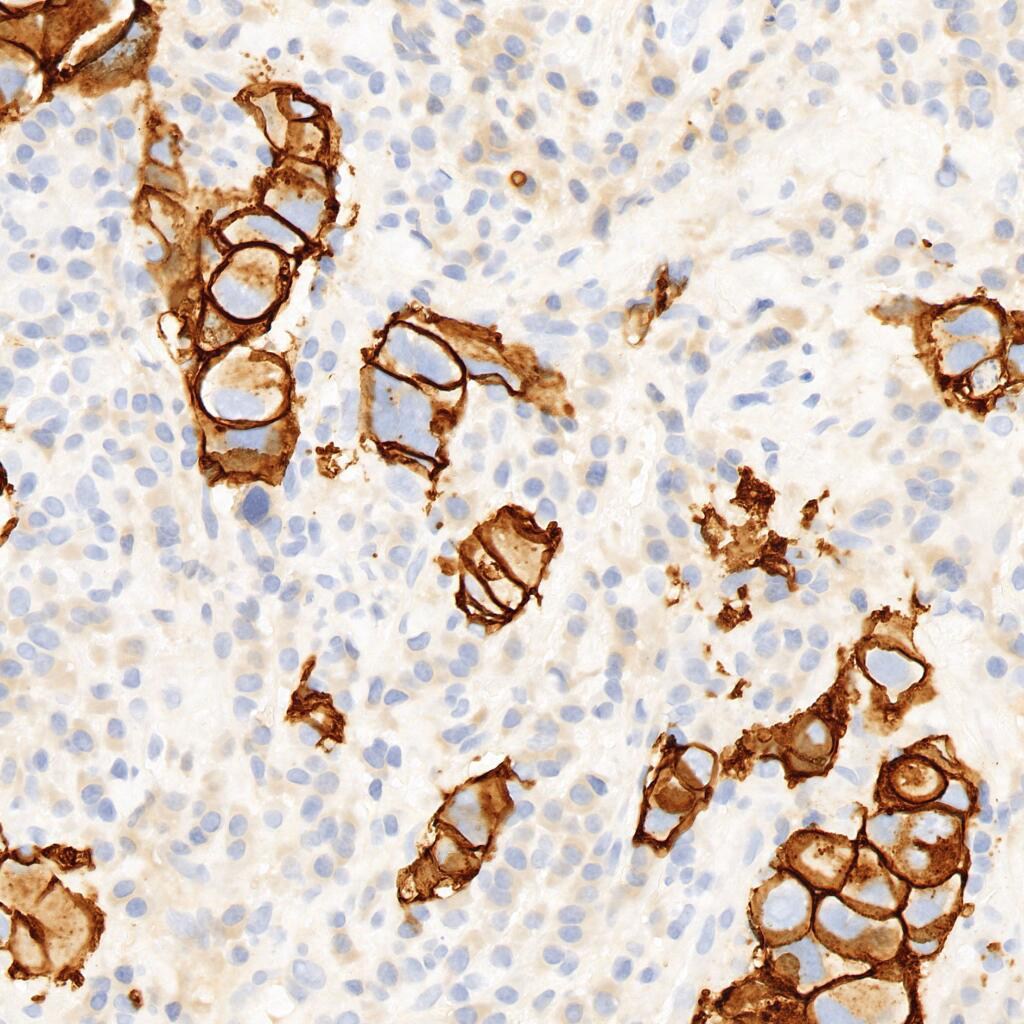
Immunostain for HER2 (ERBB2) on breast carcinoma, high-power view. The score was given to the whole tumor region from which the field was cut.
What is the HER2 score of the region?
HER2 score of the region: 3+, positive. This score means intense, complete circumferential membrane staining in over 10% of tumor cells. A patient's HER2 score is read over the whole tumor, not one field.